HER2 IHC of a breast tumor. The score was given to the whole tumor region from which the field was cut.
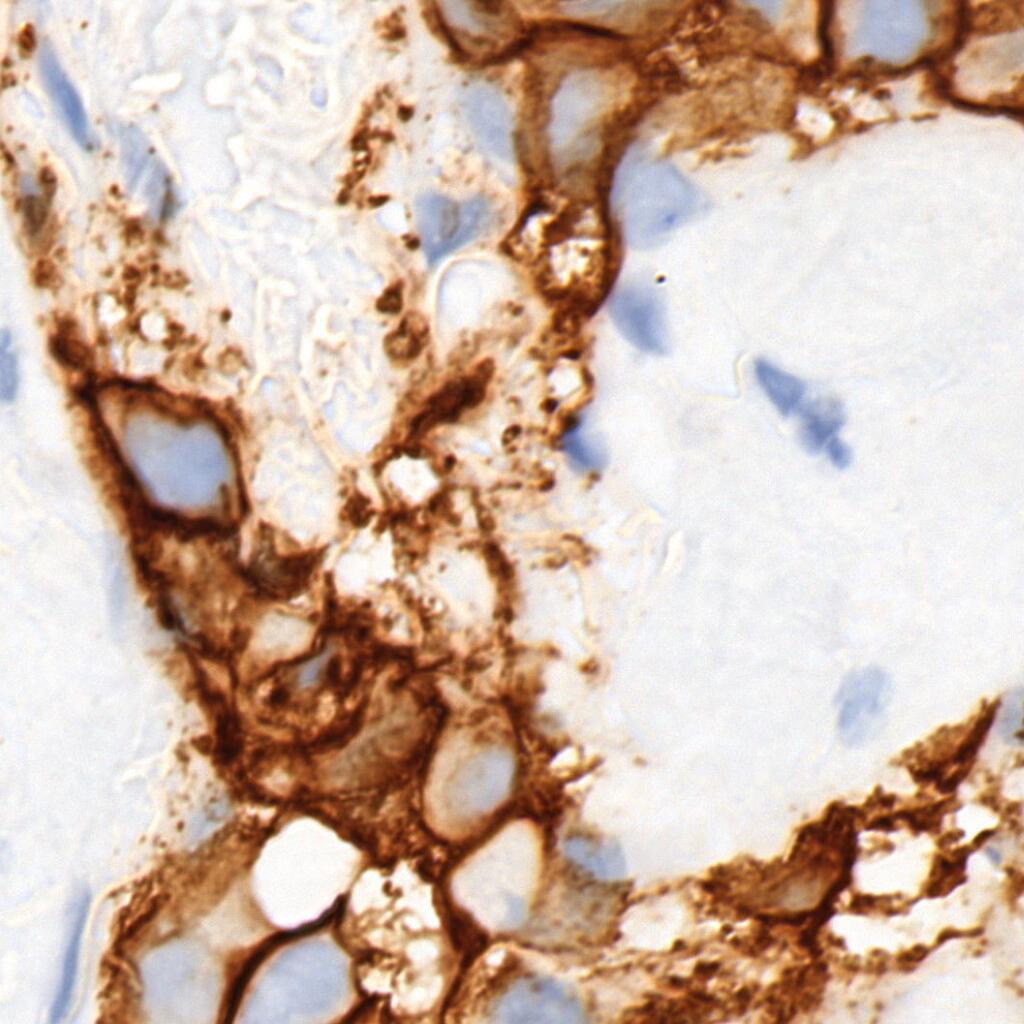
HER2 score of the region: 3+, positive. One field does not decide a patient's score, which is read over all tumor cells in the specimen.